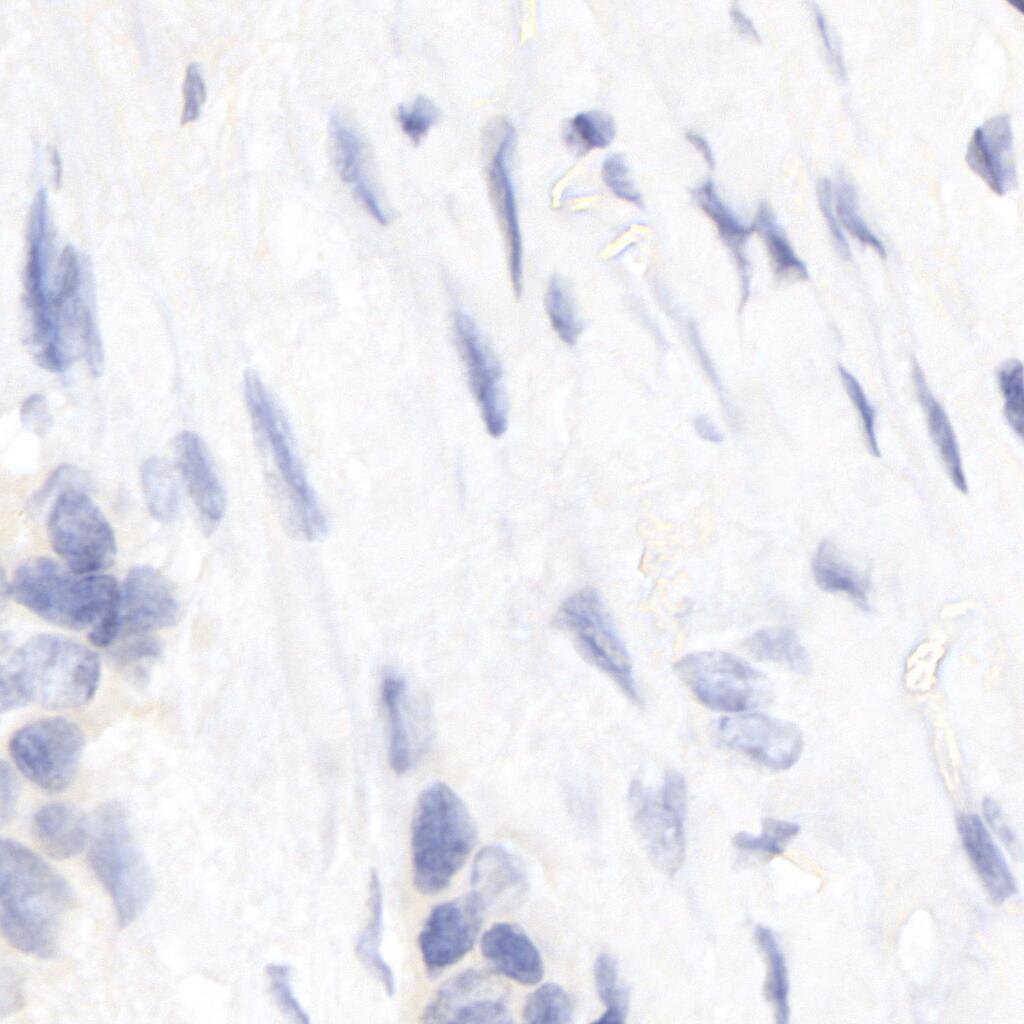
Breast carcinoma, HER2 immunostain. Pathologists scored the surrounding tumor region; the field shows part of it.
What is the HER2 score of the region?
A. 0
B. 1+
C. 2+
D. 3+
A. 0